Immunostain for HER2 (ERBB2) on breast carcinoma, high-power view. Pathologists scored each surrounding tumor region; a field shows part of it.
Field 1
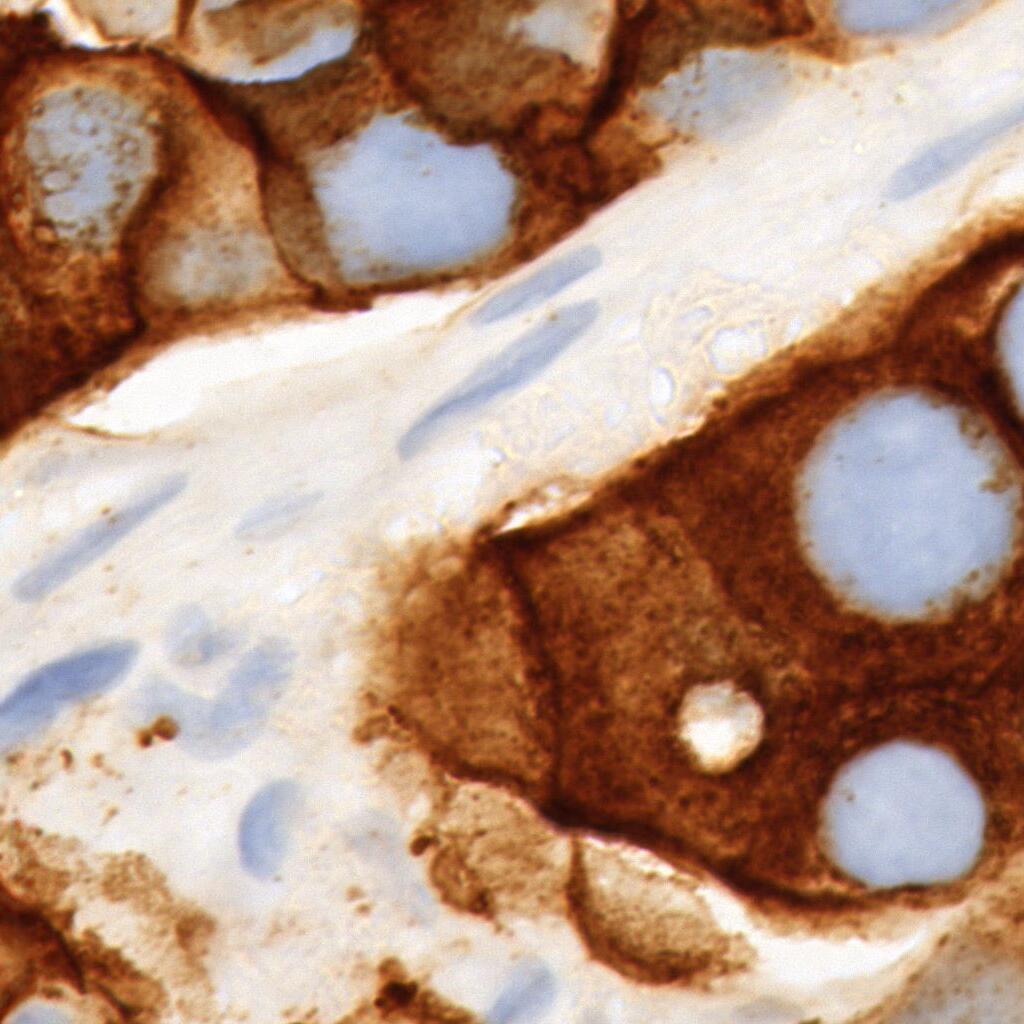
IHC score of the tumor region: 3+, positive. This score means intense, complete circumferential membrane staining in over 10% of tumor cells. One field does not decide a patient's score, which is read over all tumor cells in the specimen.
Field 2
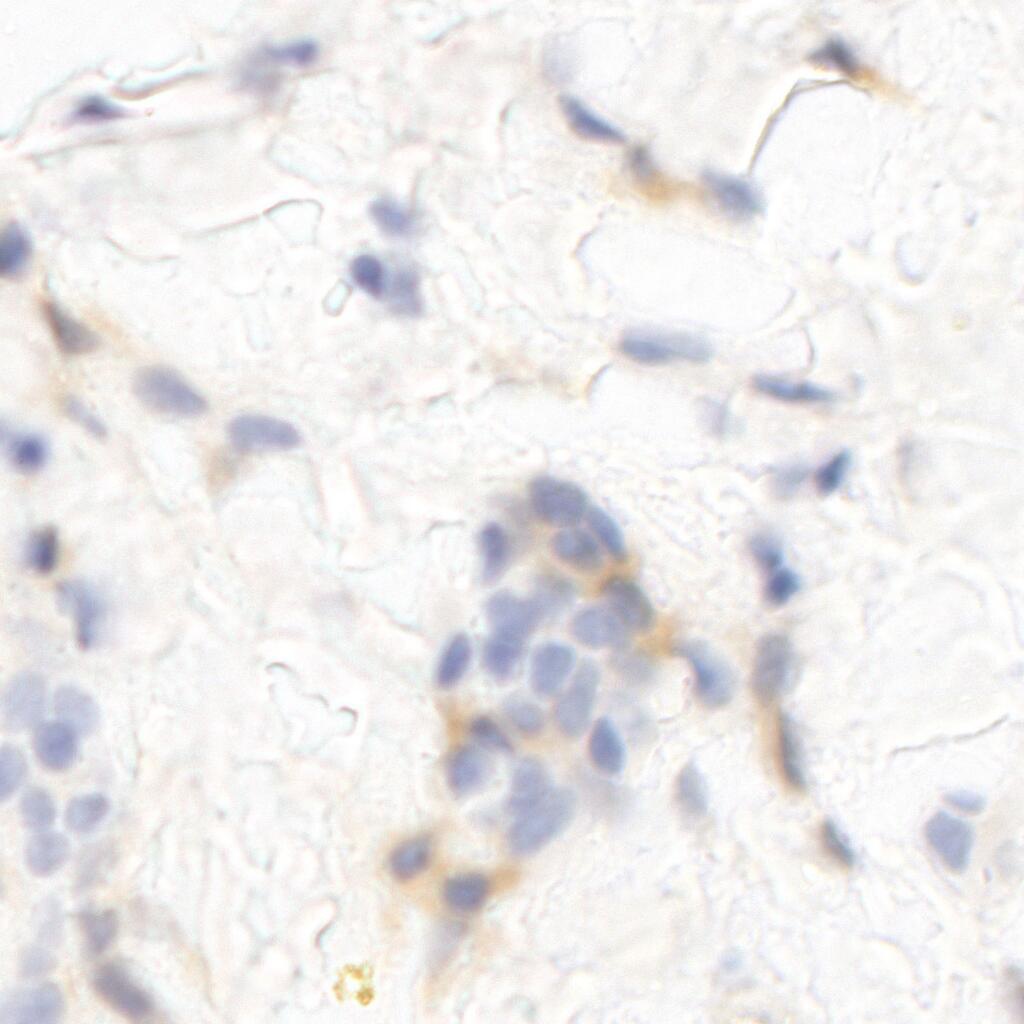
The region scores 0, which is negative.
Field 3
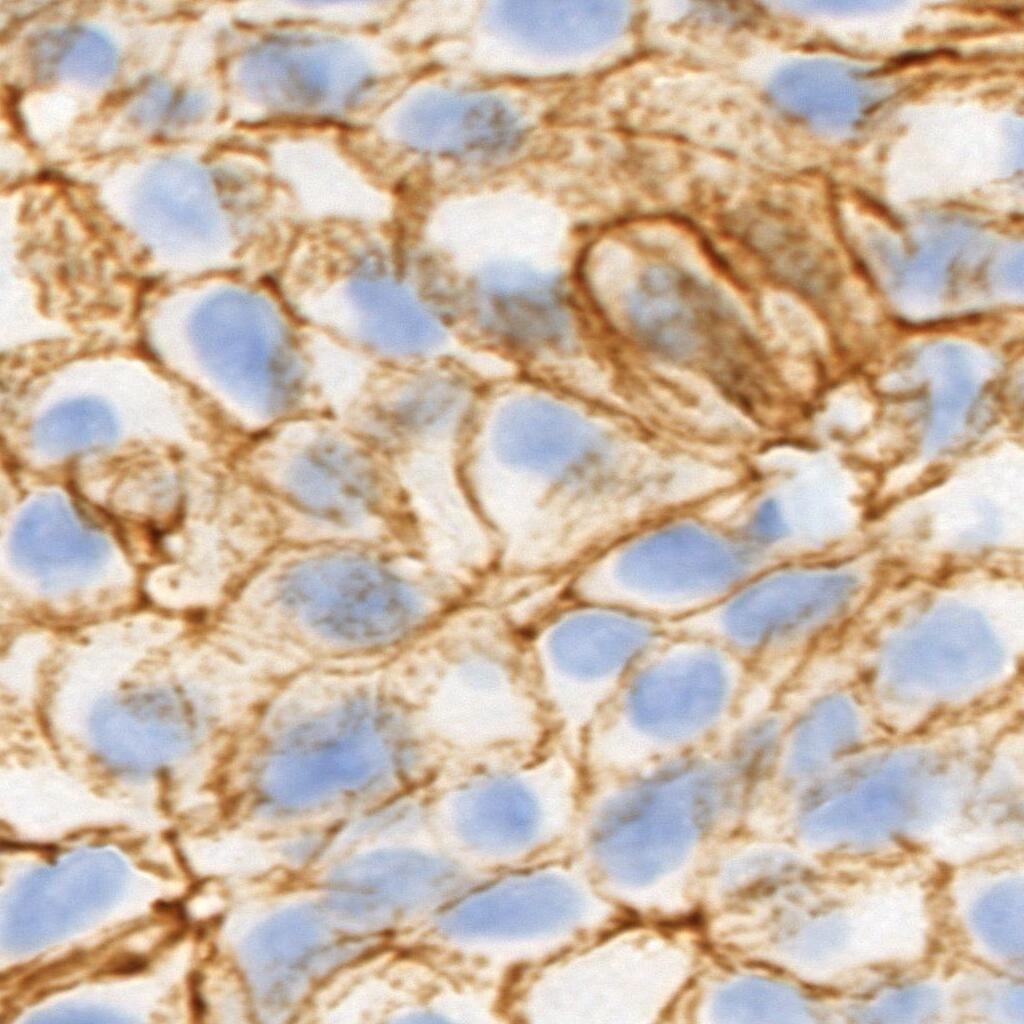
The region is equivocal for HER2 by immunohistochemistry (score 2+).
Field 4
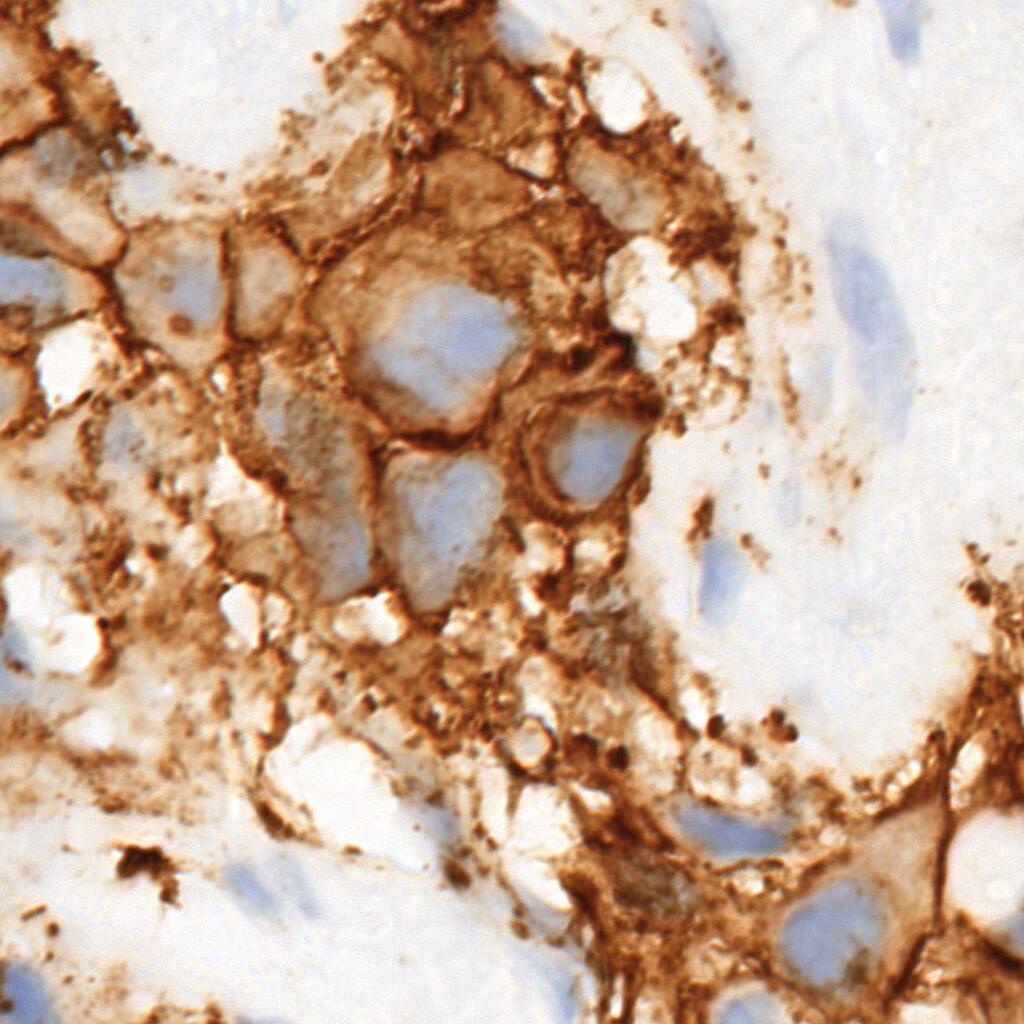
HER2 score of the region: 3+, positive. This score means strong, complete circumferential membrane staining in more than 10% of tumor cells.